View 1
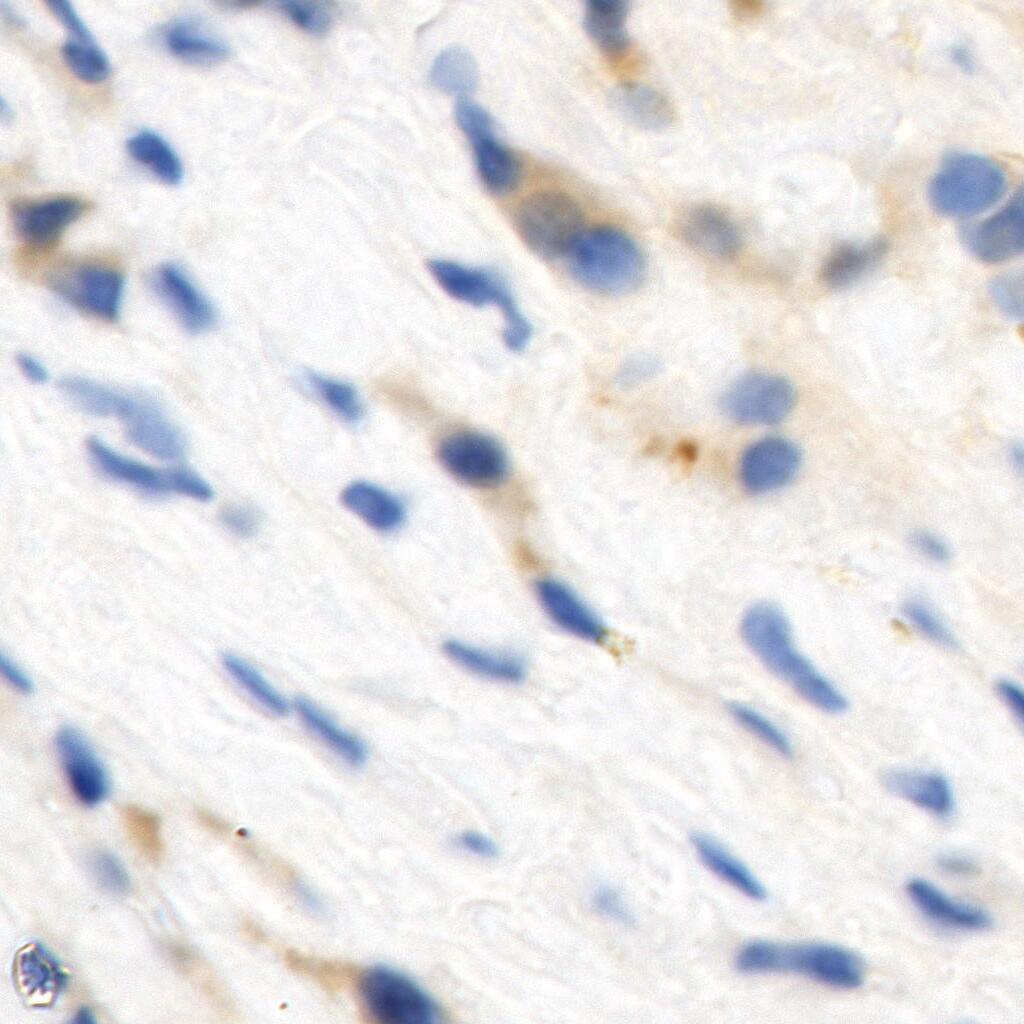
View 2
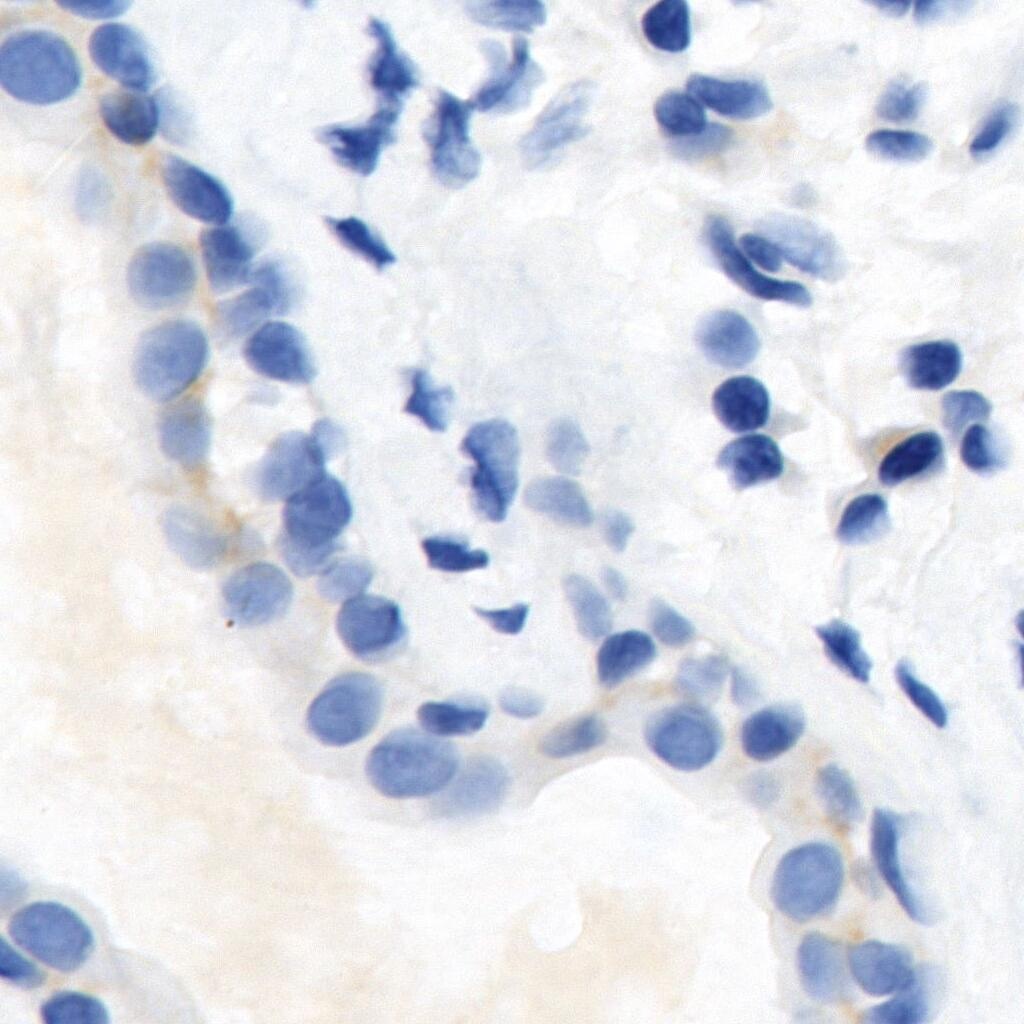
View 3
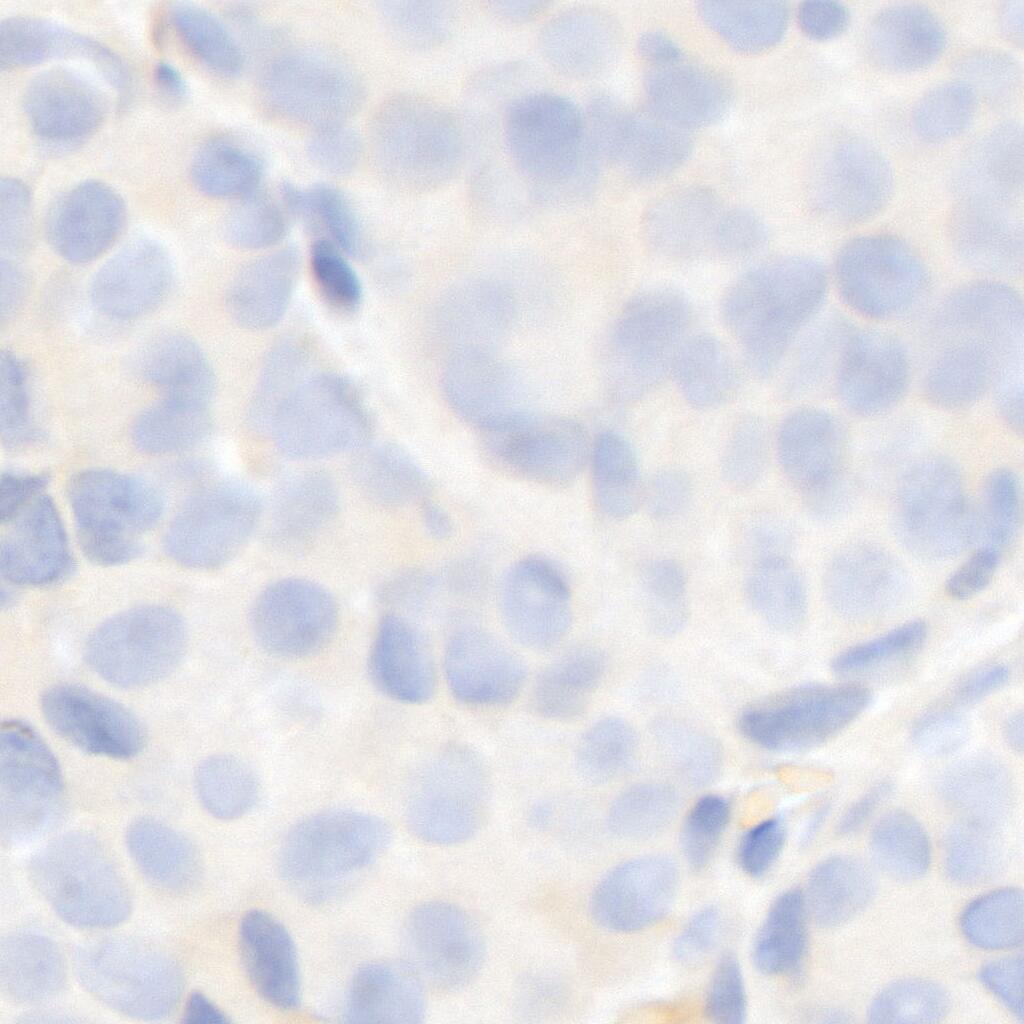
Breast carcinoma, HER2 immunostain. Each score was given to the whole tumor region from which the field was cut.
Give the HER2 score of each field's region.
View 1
IHC score of the tumor region: 0, negative.
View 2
IHC score of the tumor region: 0 (negative).
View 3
The region is negative for HER2 by immunohistochemistry (score 0).